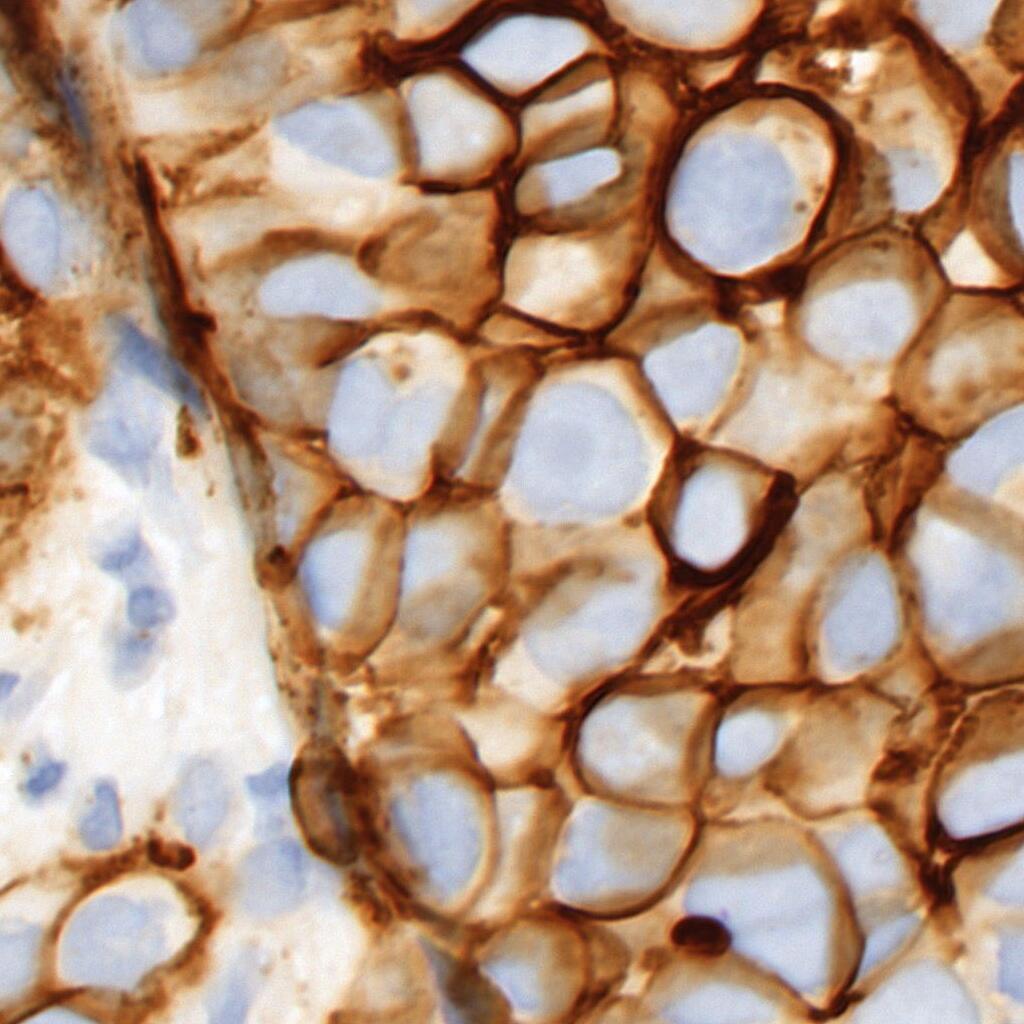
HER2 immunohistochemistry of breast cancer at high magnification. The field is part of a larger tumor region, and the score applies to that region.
The region is positive for HER2 by immunohistochemistry (score 3+).